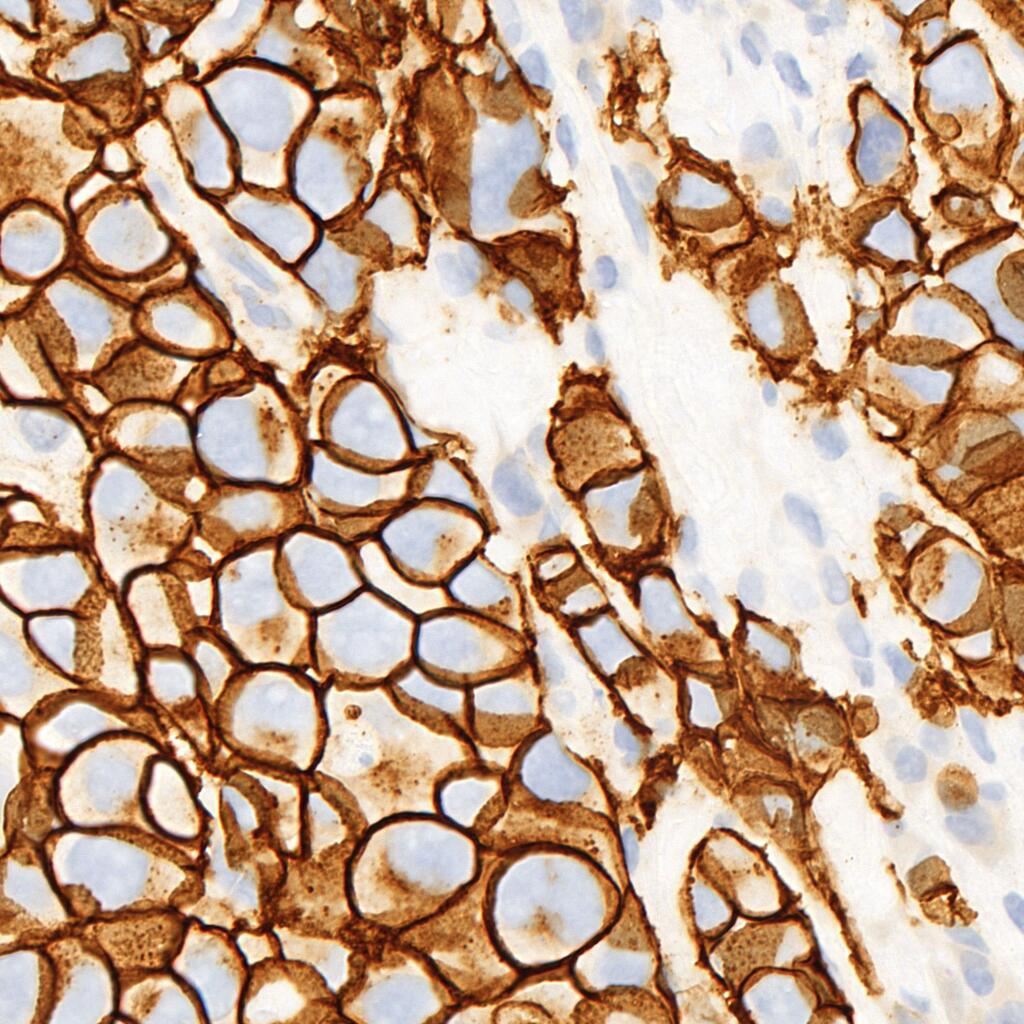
HER2 IHC of a breast tumor.
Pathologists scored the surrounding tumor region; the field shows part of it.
Region's HER2 IHC score: 3+
Interpretation: positive